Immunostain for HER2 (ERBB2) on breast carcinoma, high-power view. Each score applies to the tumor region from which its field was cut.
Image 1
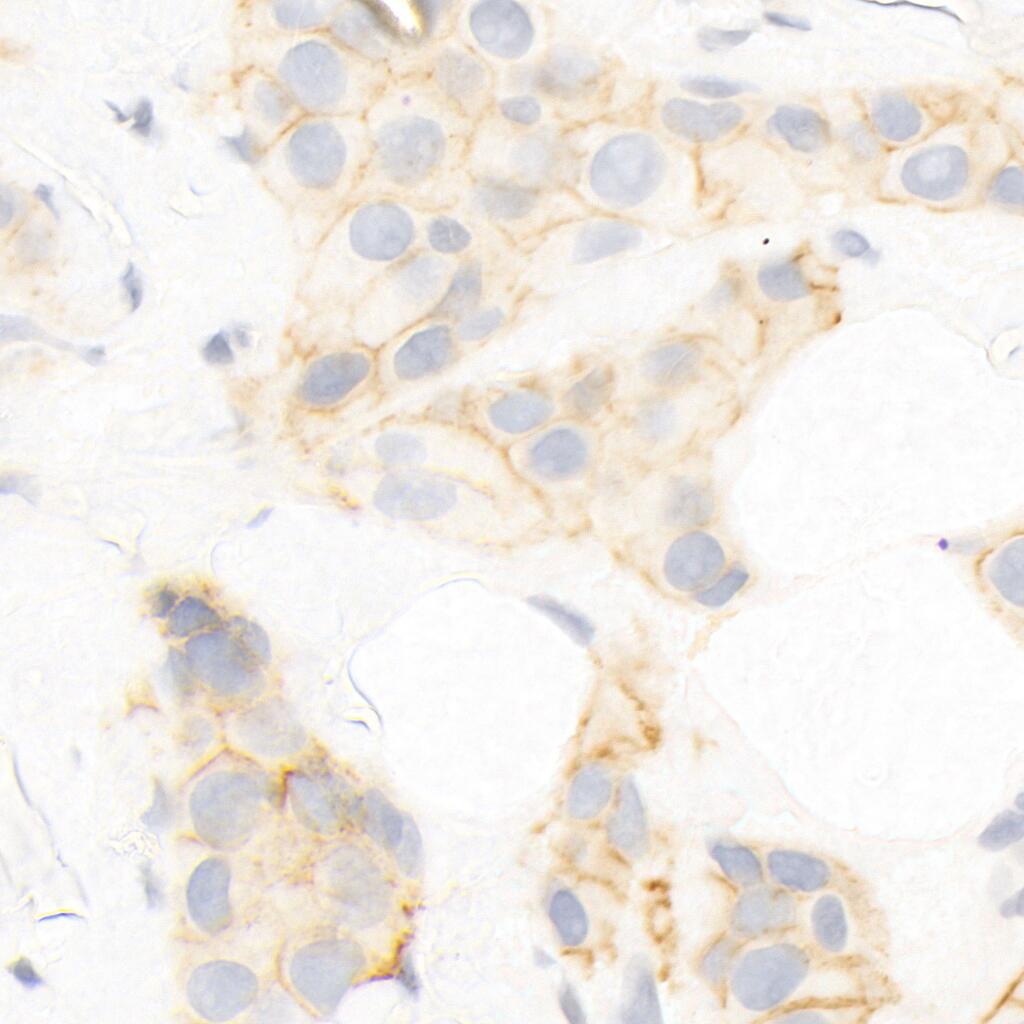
{"region_her2_score": "1+", "interpretation": "negative"}
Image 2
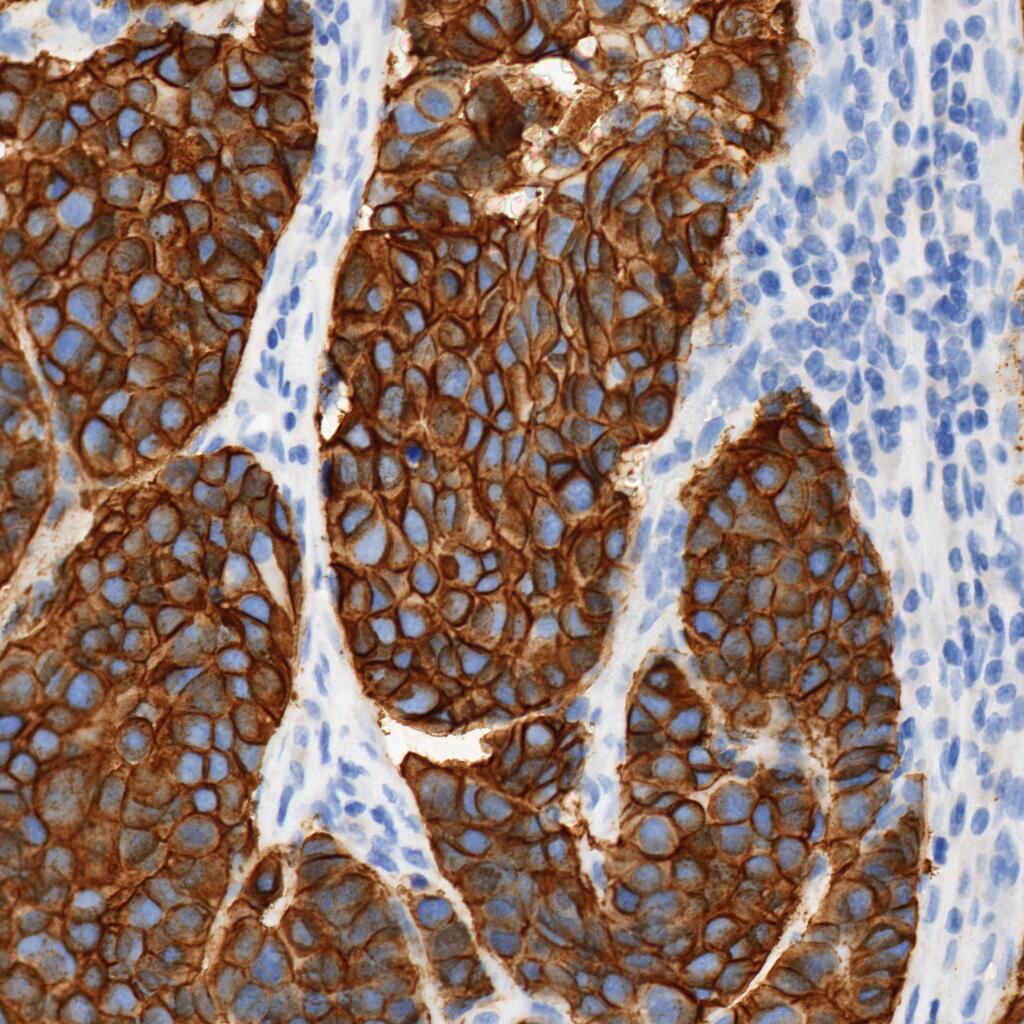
{"region_her2_ihc_score": "3+", "interpretation": "positive"}
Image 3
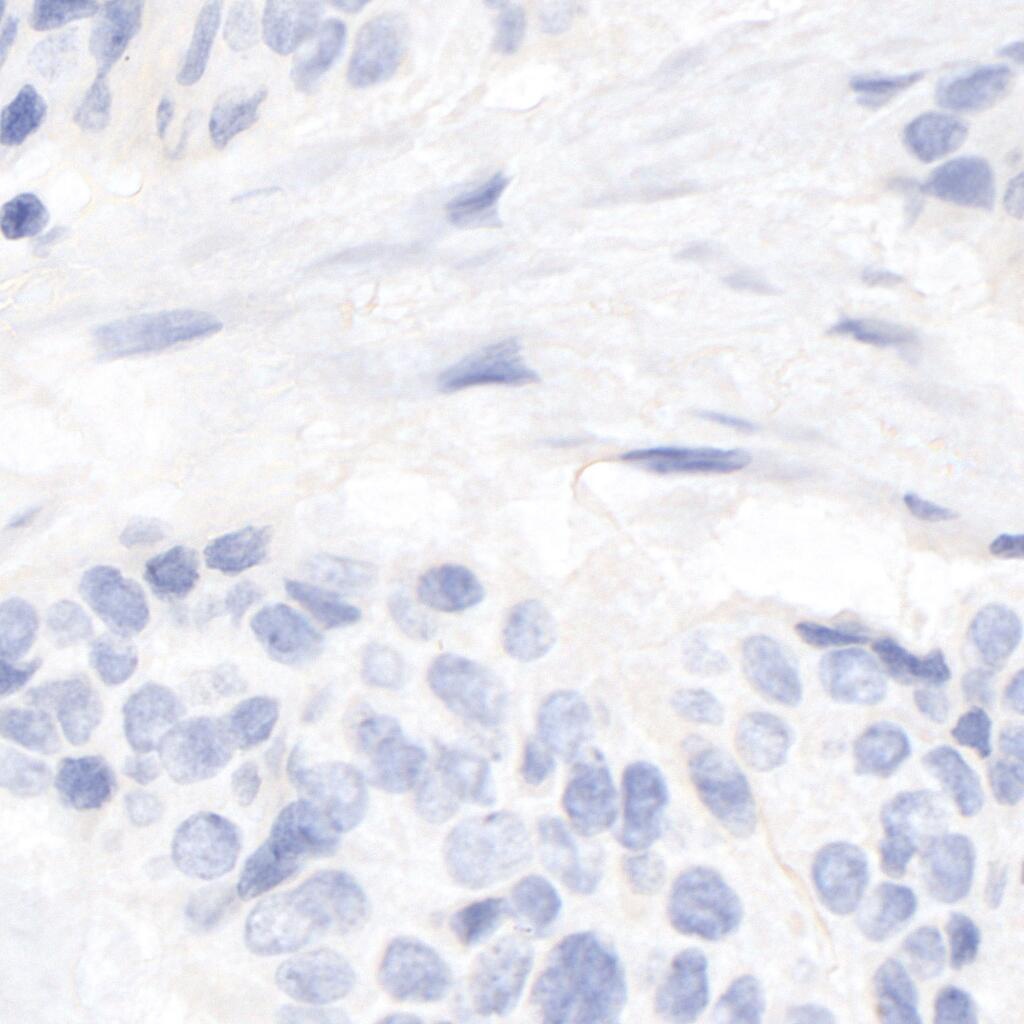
{"region_her2_score": "0", "interpretation": "negative"}
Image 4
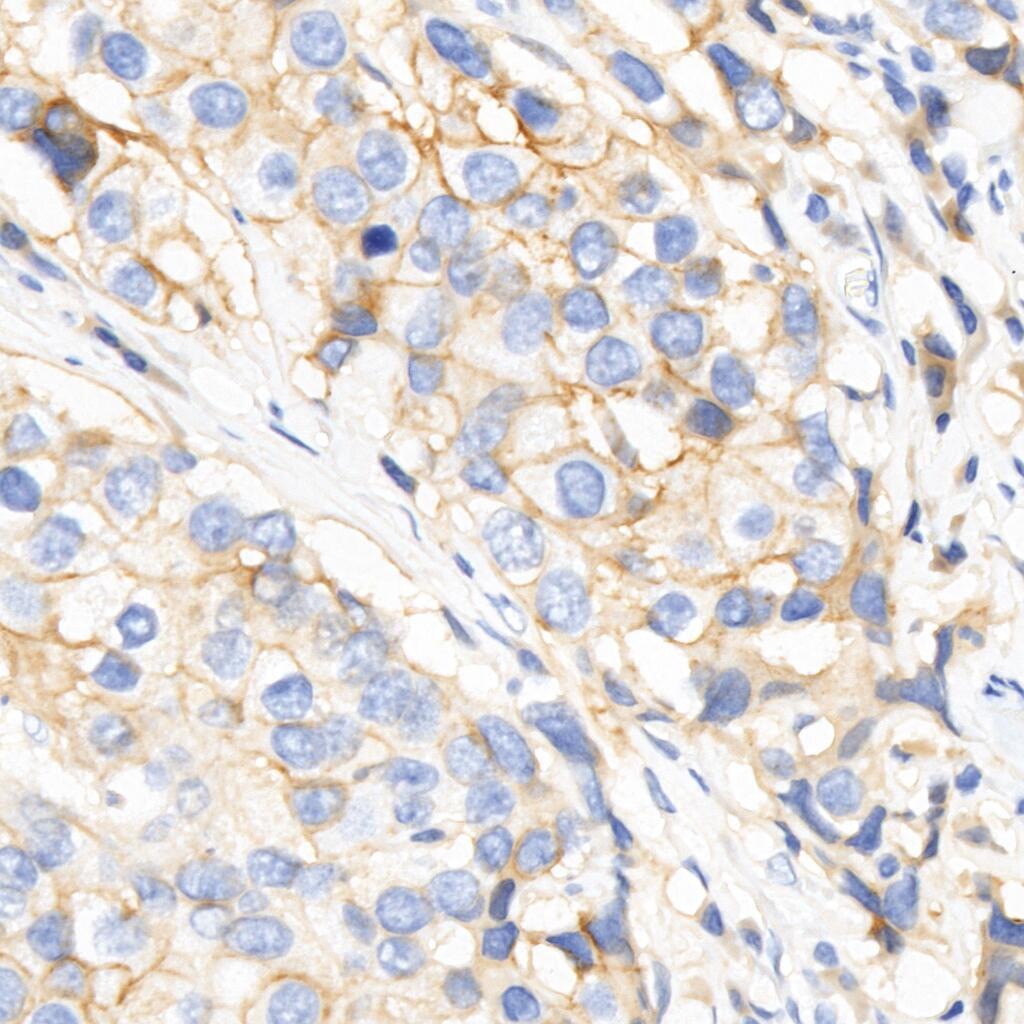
{"region_her2_score": "2+", "interpretation": "equivocal"}